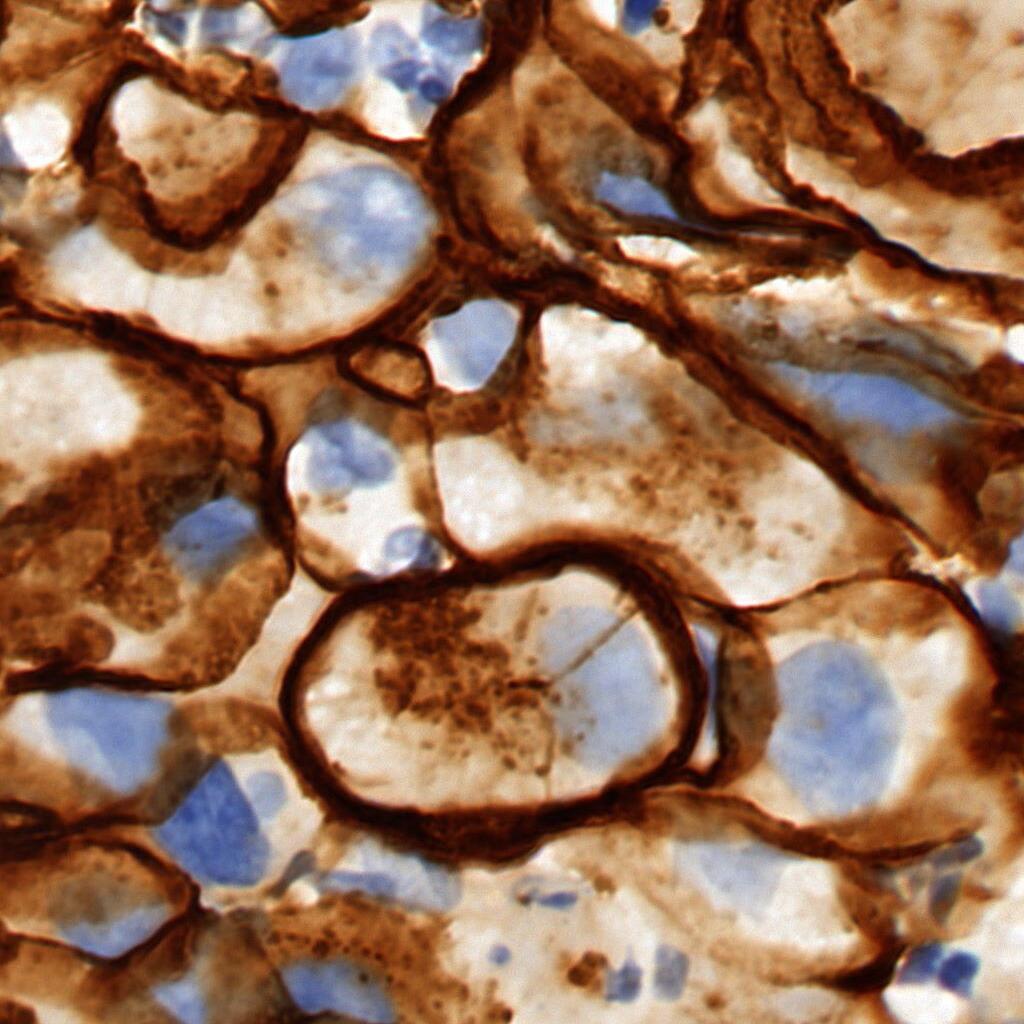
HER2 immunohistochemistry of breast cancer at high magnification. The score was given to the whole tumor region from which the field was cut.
HER2 score of the region: 3+, positive. This score means strong, complete circumferential membrane staining in more than 10% of tumor cells.